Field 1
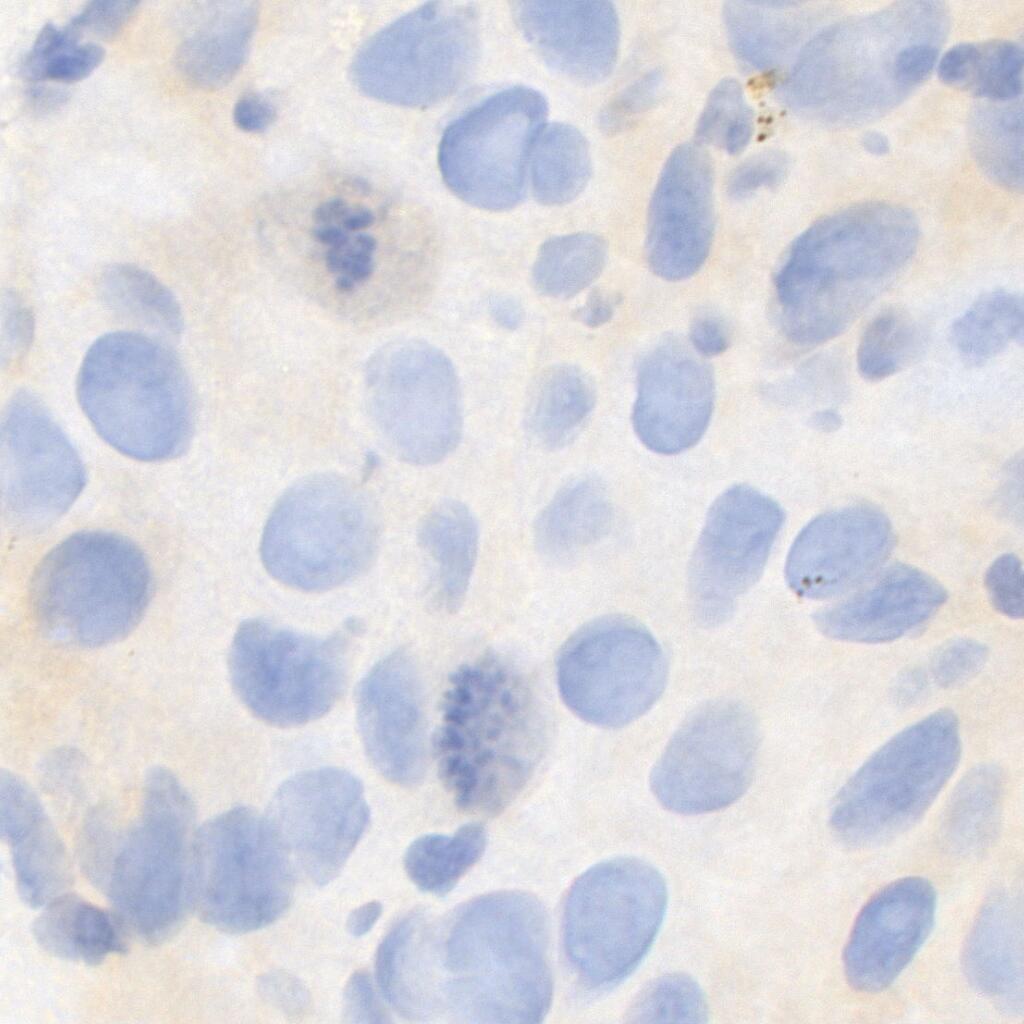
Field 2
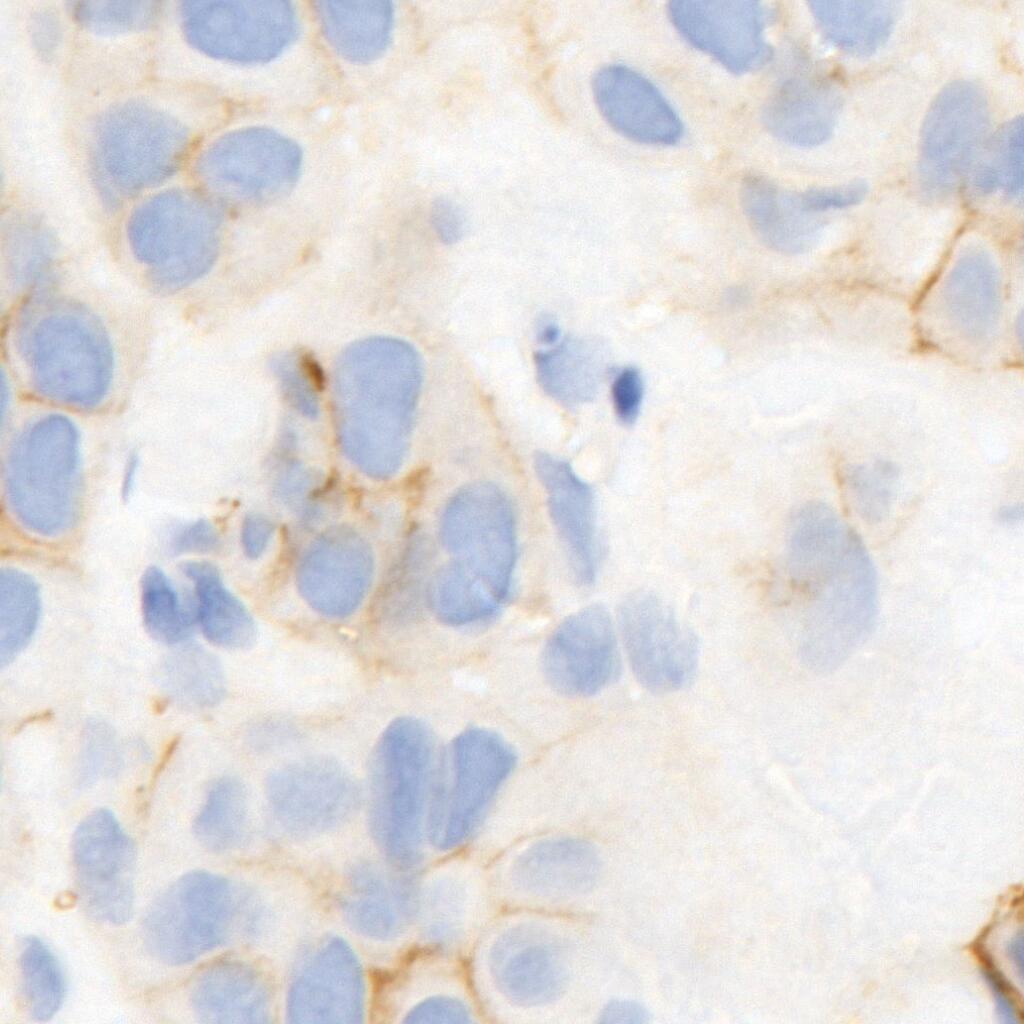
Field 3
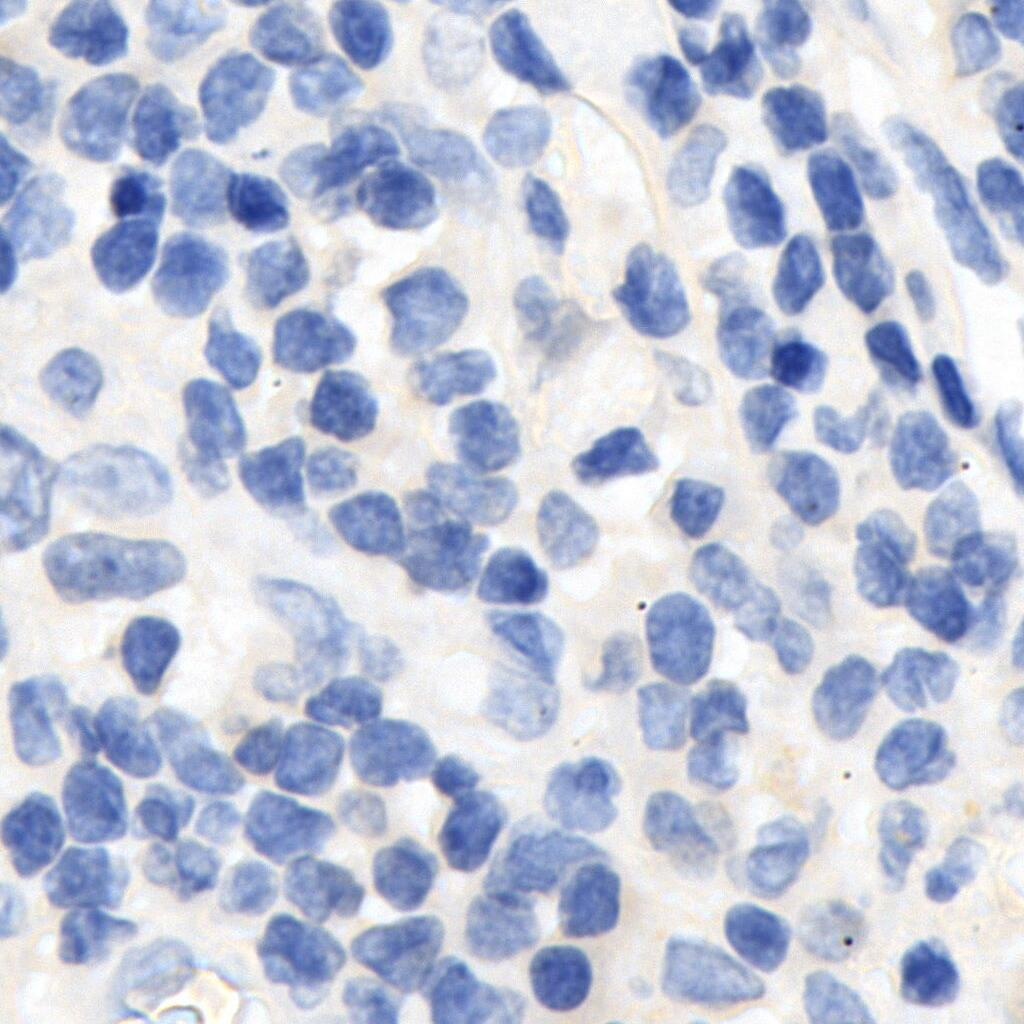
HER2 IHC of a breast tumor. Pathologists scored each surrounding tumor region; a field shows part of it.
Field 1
{"region_her2_score": "0", "interpretation": "negative"}
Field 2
{"region_her2_score": "1+", "interpretation": "negative"}
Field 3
{"region_her2_score": "0", "interpretation": "negative"}